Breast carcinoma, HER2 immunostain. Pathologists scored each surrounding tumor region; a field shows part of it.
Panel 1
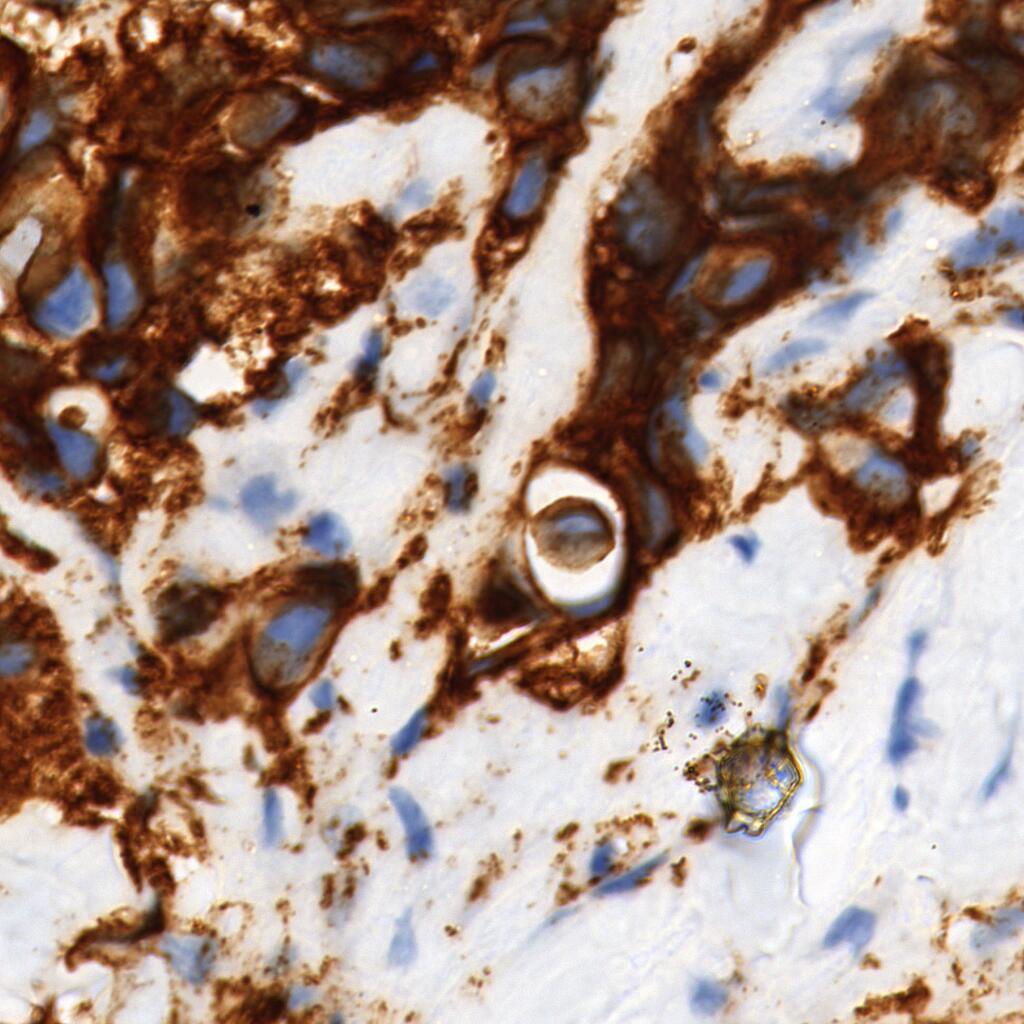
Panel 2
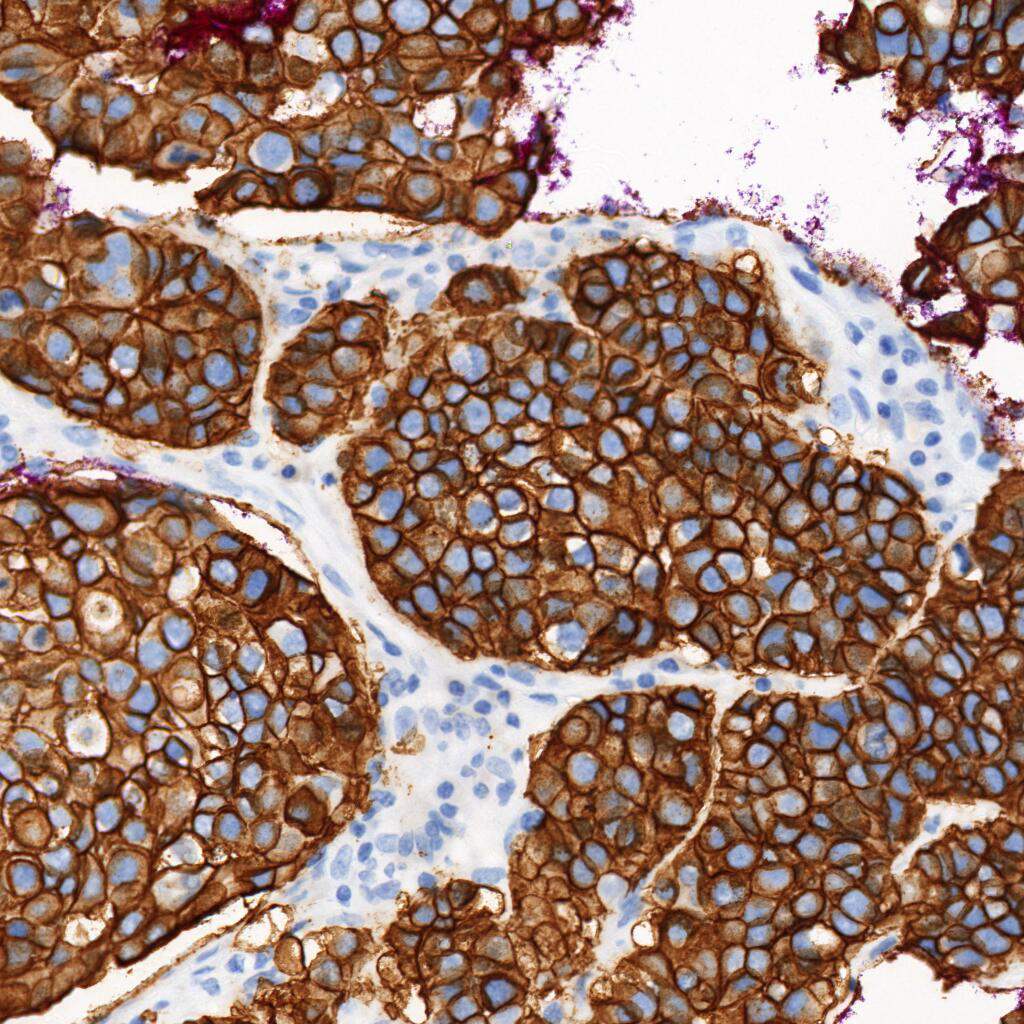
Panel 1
Region's HER2 IHC score: 3+, positive.
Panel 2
The region scores 3+, which is positive.